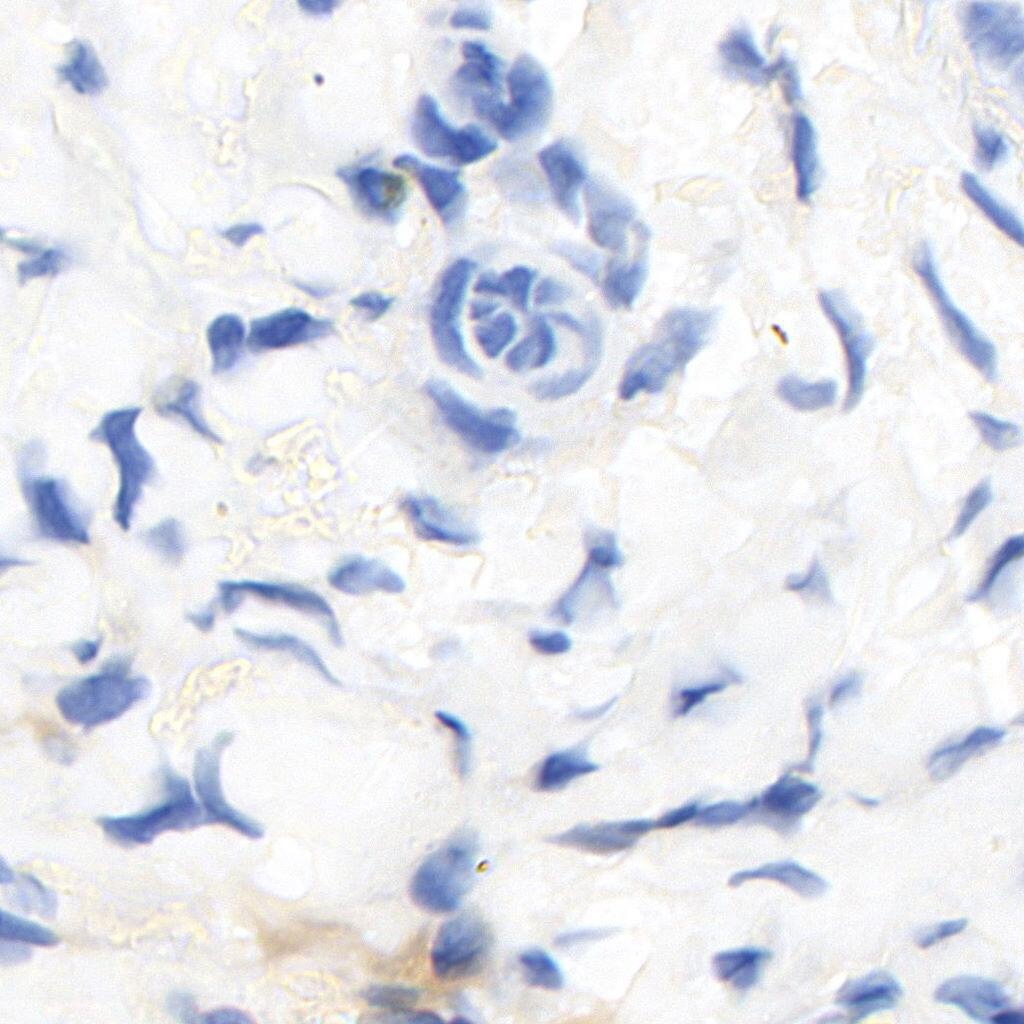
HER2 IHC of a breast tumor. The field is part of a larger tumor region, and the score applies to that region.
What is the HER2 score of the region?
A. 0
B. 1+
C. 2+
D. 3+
A. 0